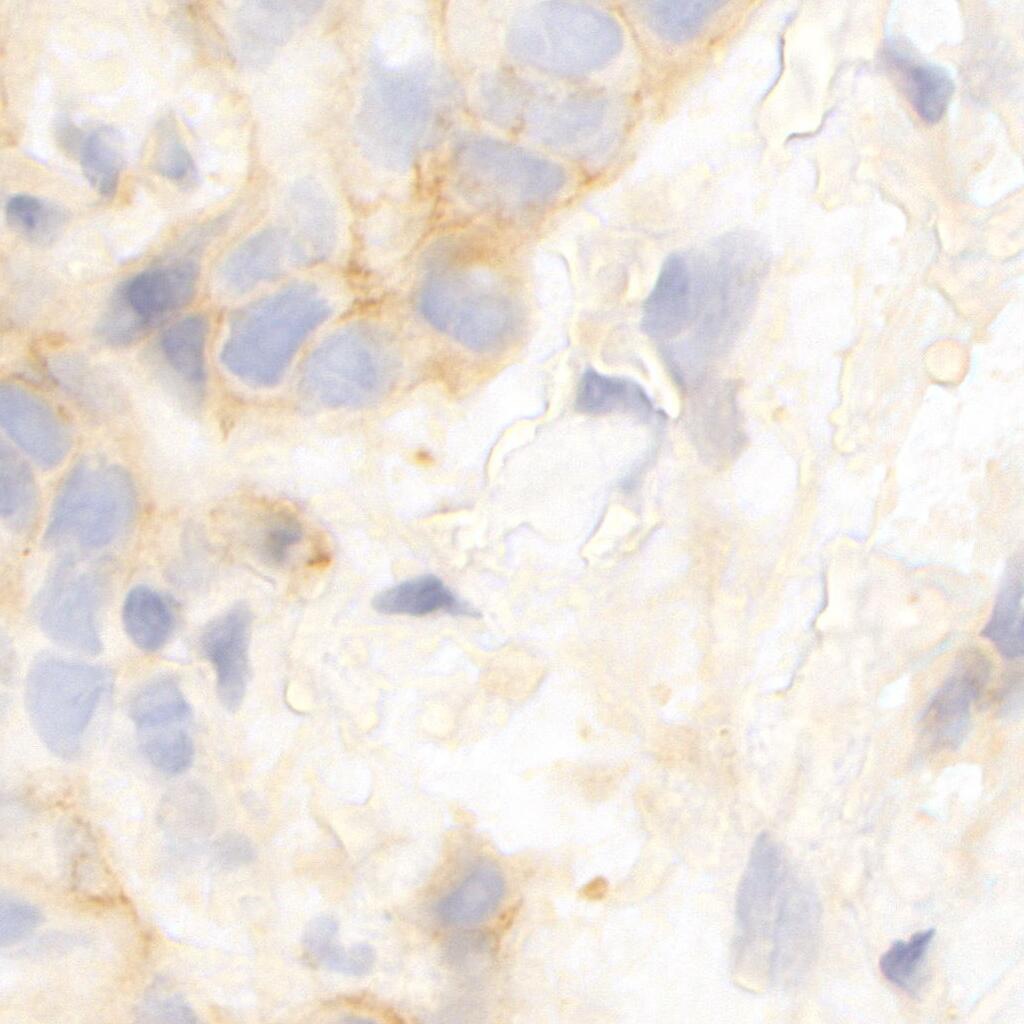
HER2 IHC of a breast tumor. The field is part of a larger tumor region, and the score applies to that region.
HER2 score of the region: 1+
Interpretation: negative